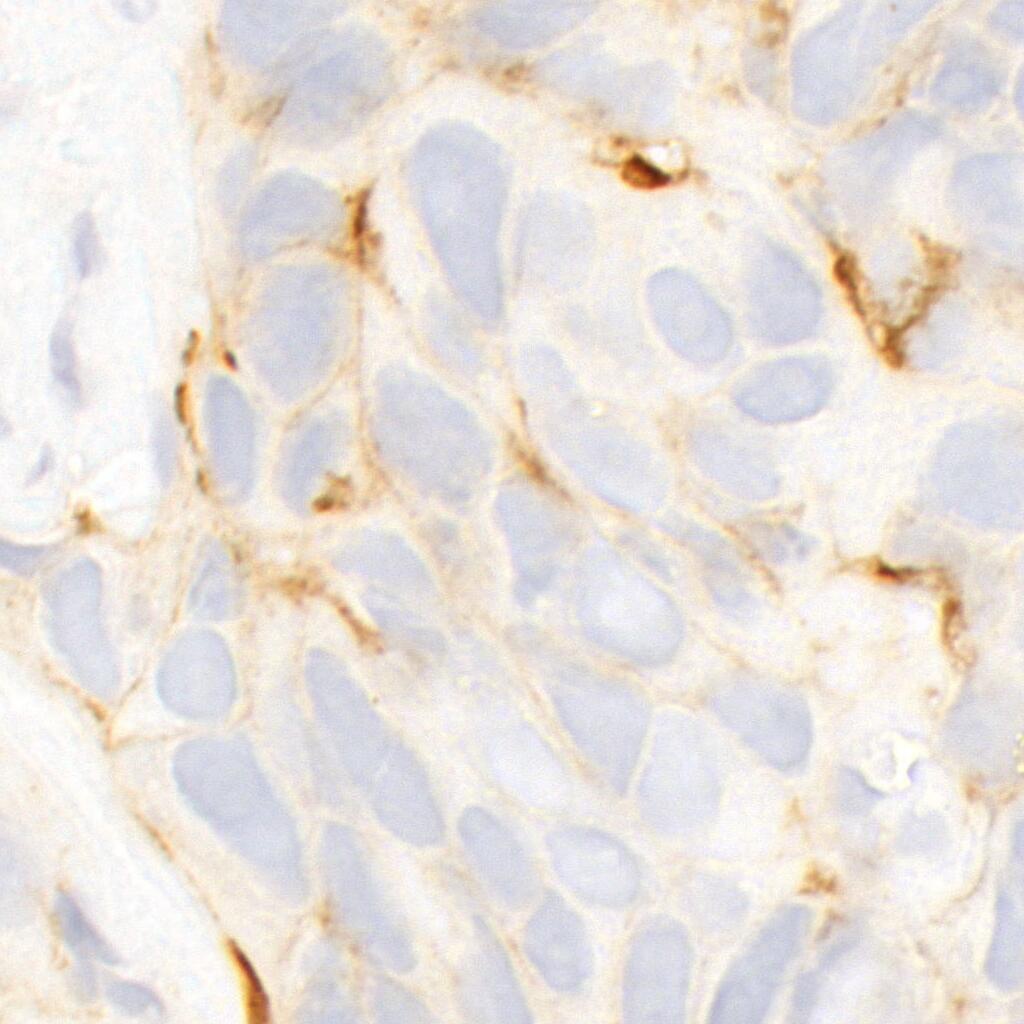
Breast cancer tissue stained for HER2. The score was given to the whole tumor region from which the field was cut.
IHC score of the tumor region: 1+
Interpretation: negative